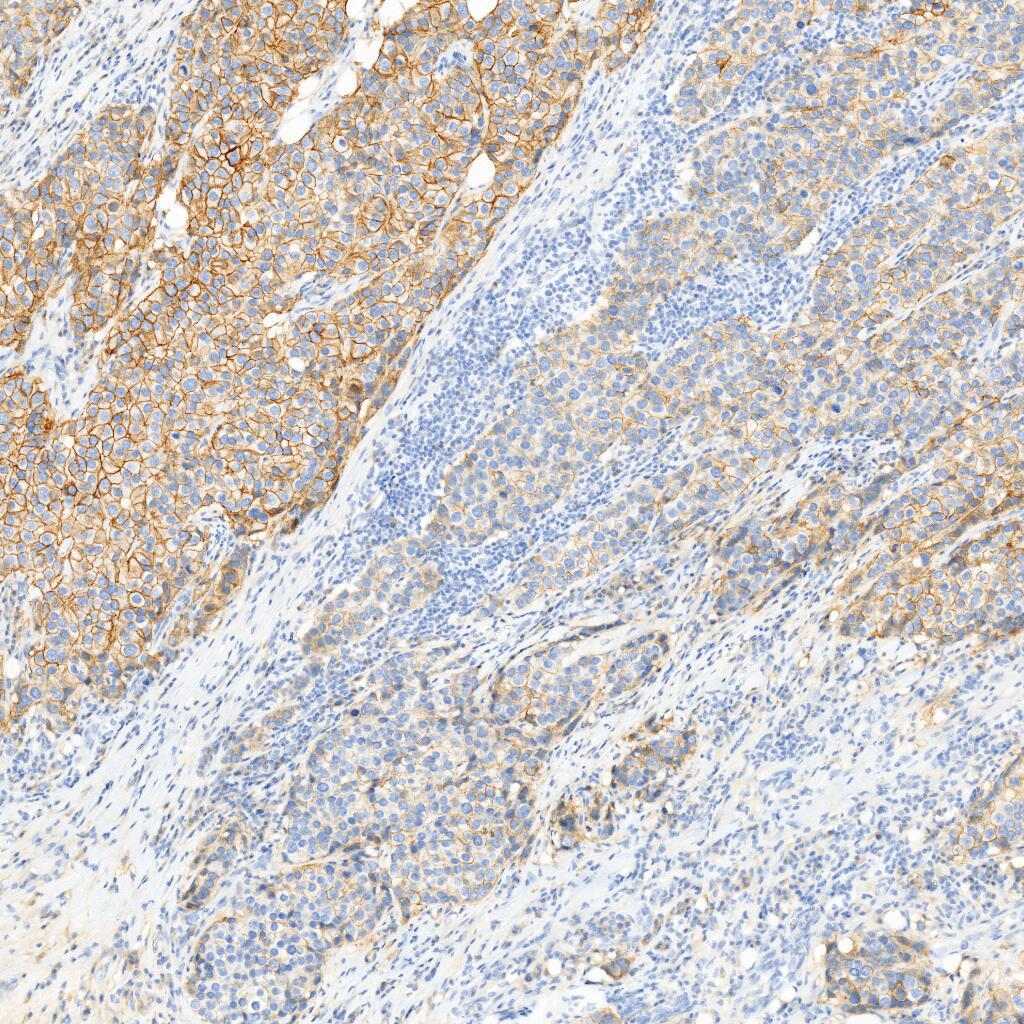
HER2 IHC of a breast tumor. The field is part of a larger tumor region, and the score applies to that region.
HER2 score of the region: 2+
Interpretation: equivocal. In situ hybridization is needed.